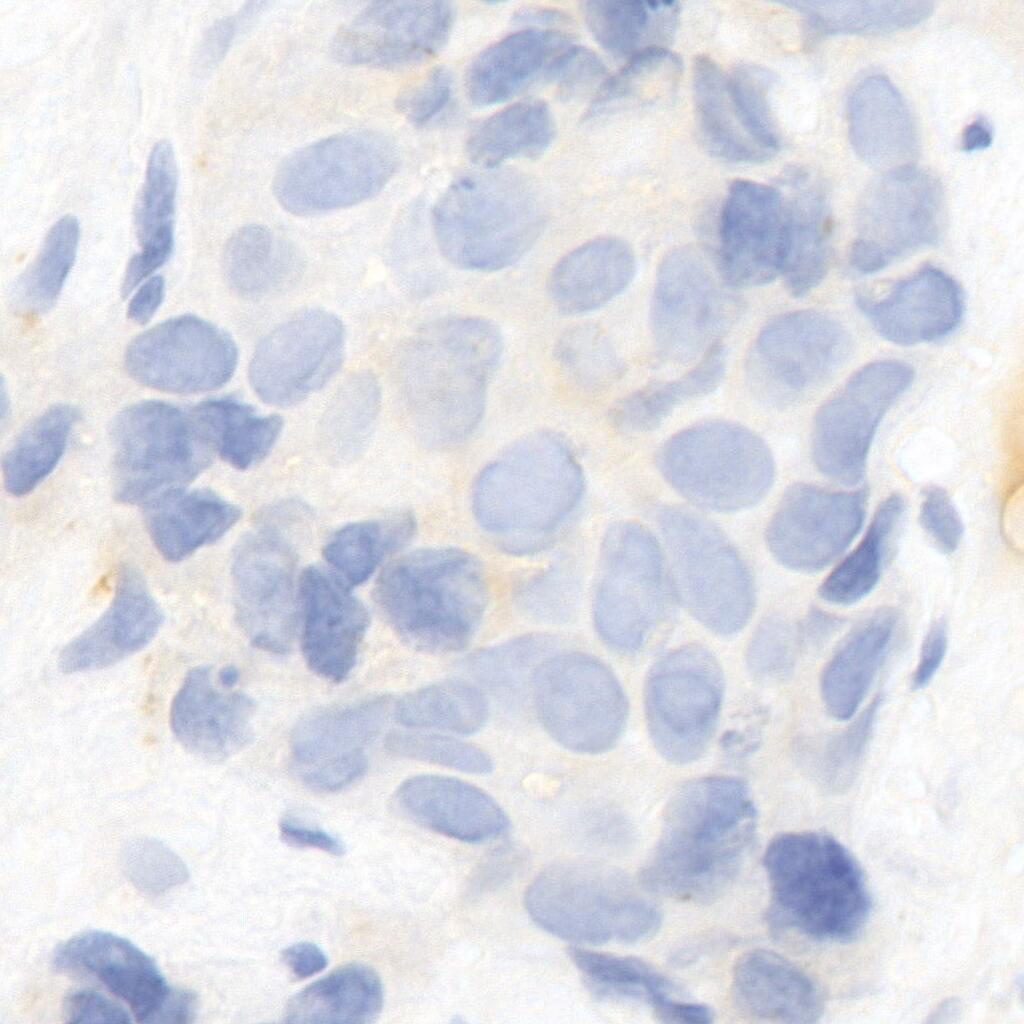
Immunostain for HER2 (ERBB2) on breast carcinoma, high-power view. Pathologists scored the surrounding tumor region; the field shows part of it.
Region's HER2 IHC score: 0, negative. A patient's HER2 score is read over the whole tumor, not one field.